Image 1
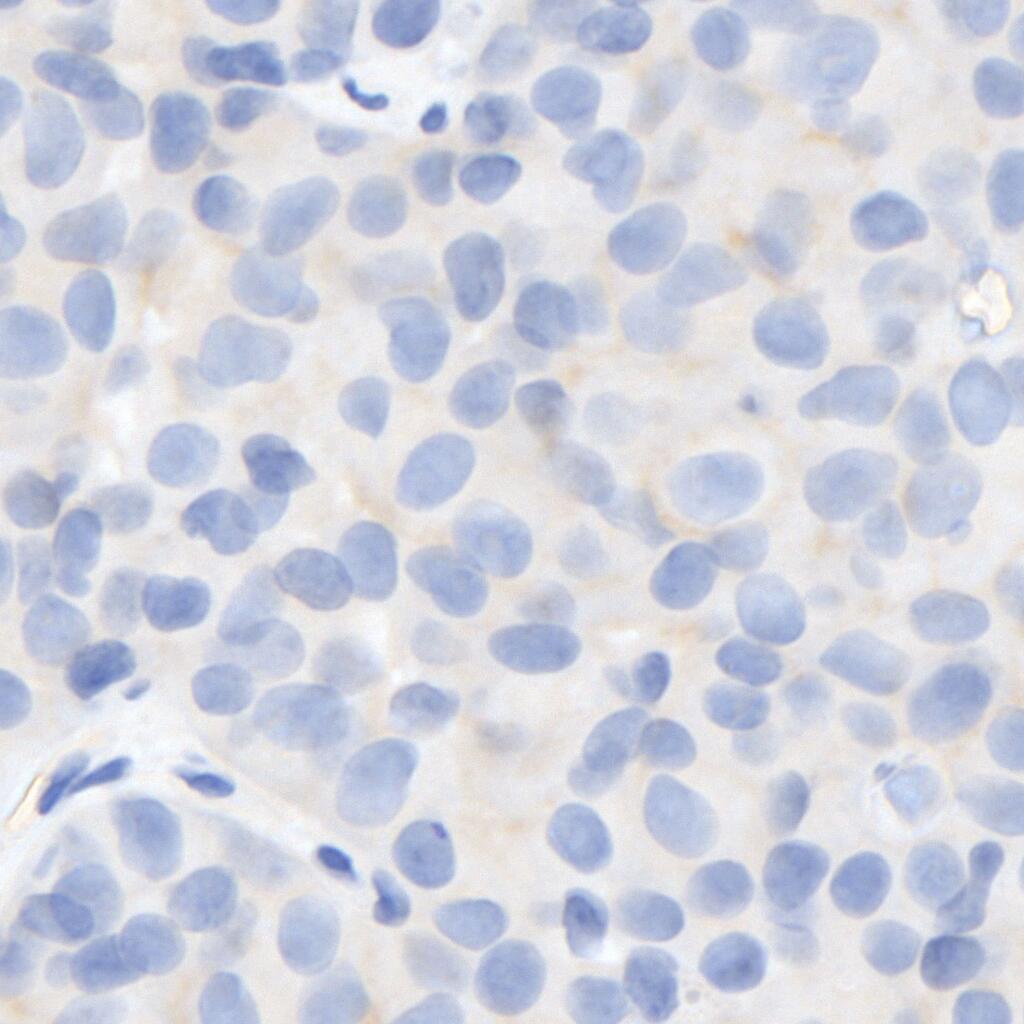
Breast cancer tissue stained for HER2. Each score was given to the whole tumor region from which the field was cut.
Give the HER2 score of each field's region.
The region is negative for HER2 by immunohistochemistry (score 0).
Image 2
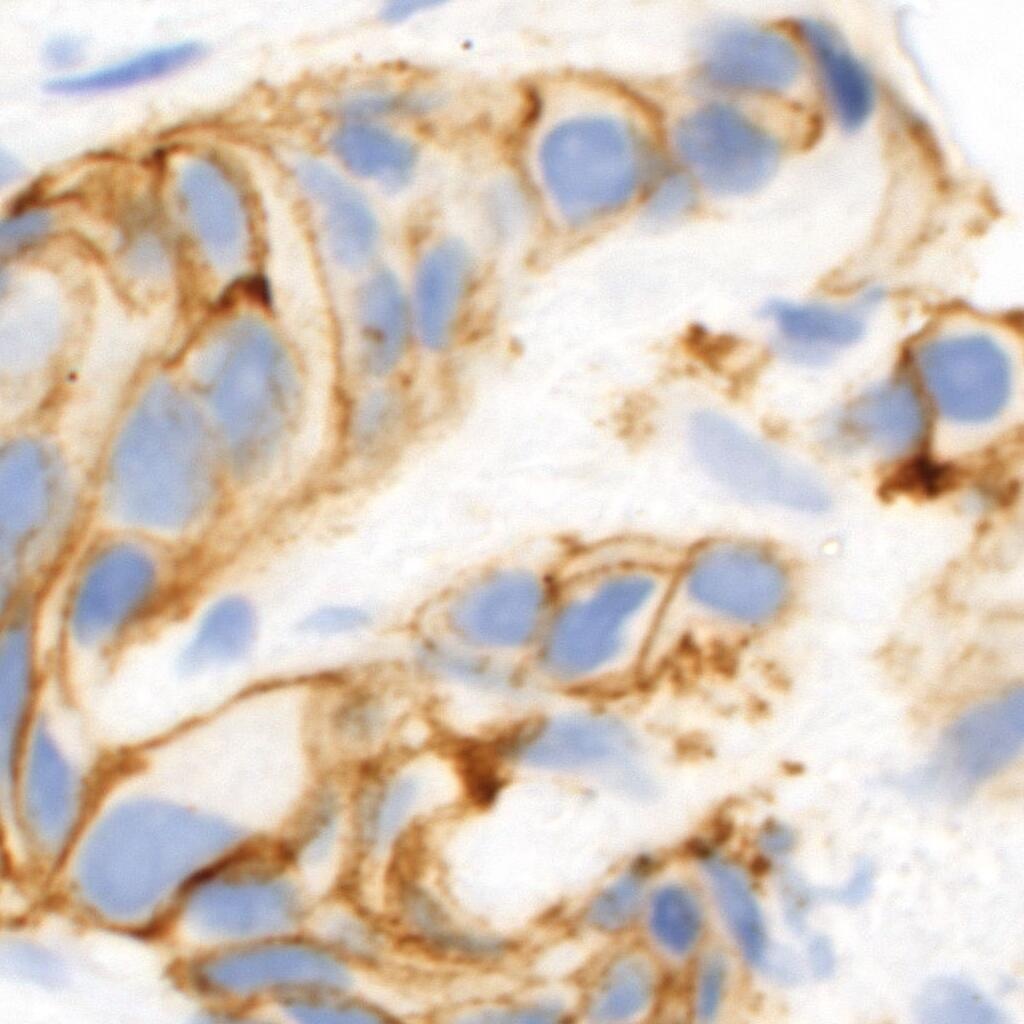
HER2 score of the region: 2+ (equivocal).